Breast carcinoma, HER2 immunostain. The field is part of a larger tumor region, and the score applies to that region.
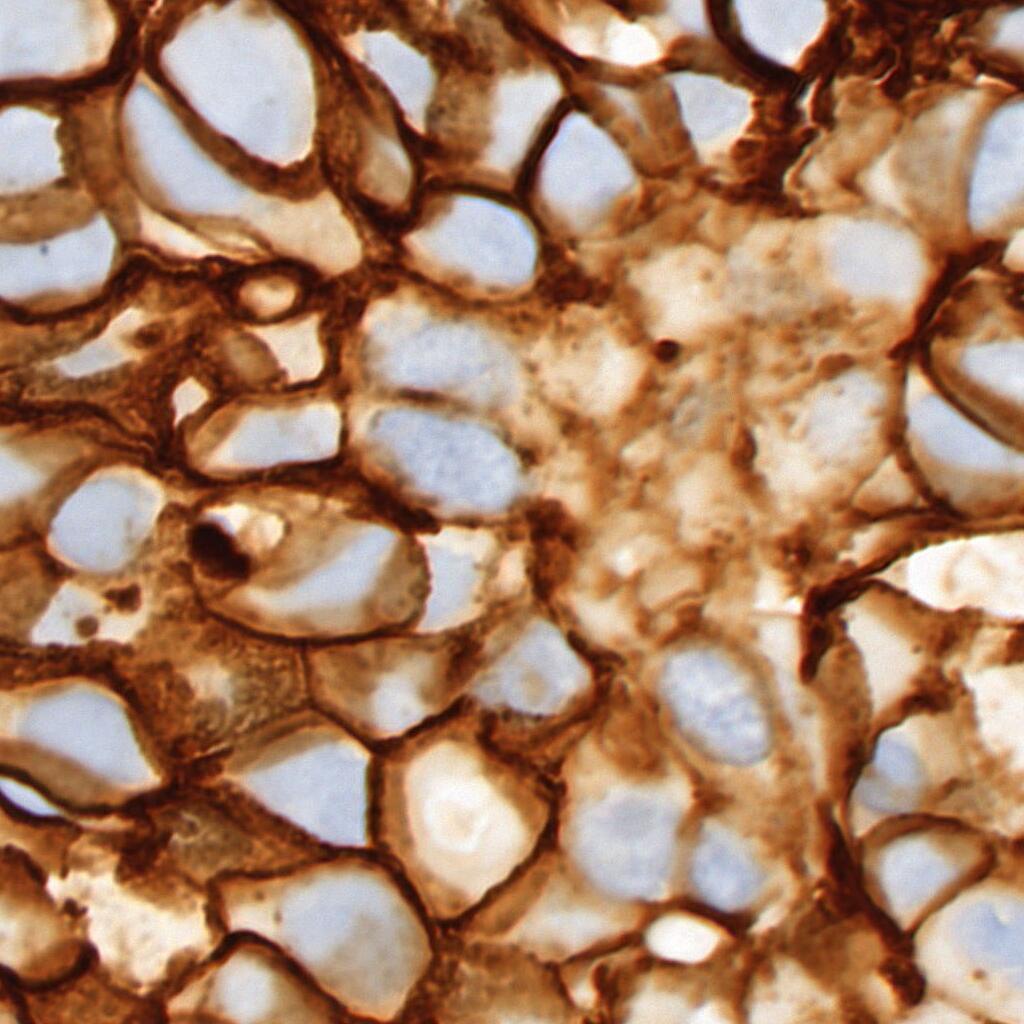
{"region_her2_score": "3+", "interpretation": "positive"}